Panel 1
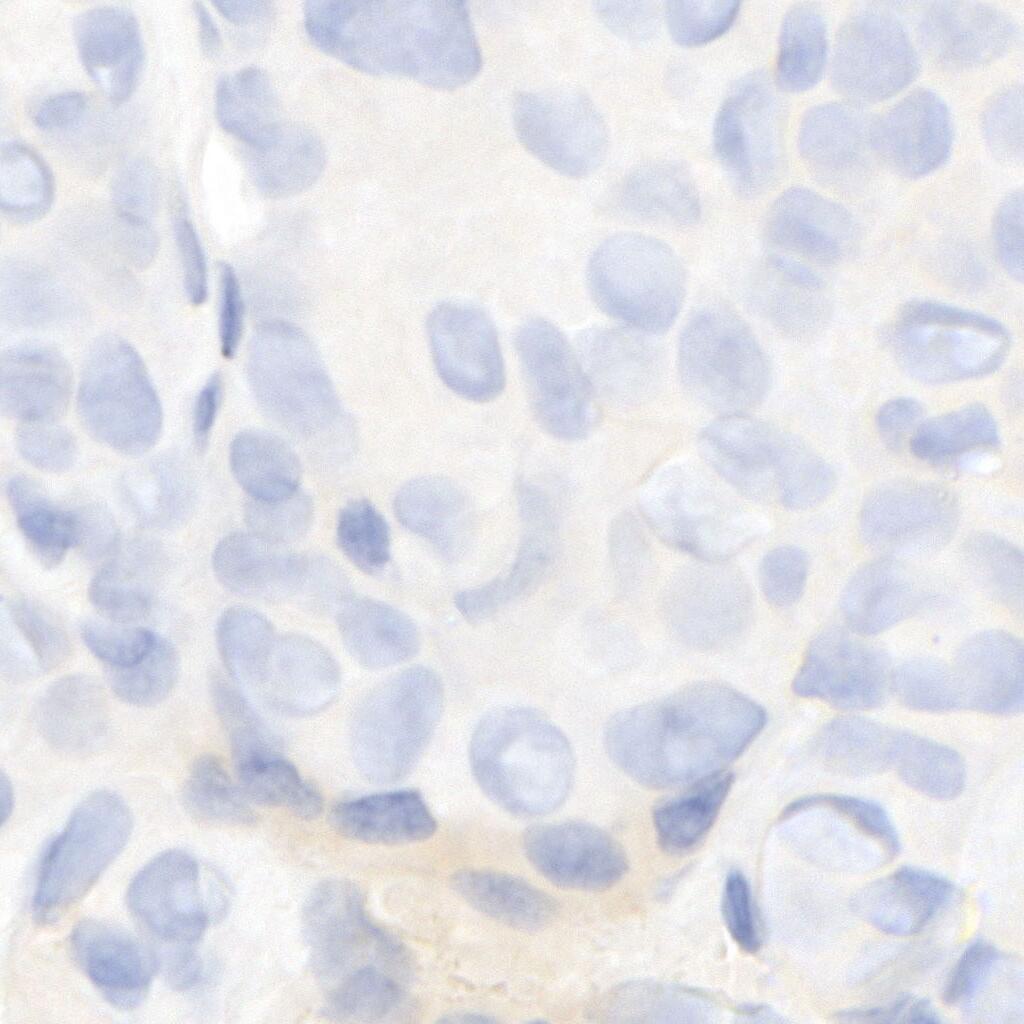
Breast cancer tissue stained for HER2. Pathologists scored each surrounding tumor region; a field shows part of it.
IHC score of the tumor region: 0 (negative). One field does not decide a patient's score, which is read over all tumor cells in the specimen.
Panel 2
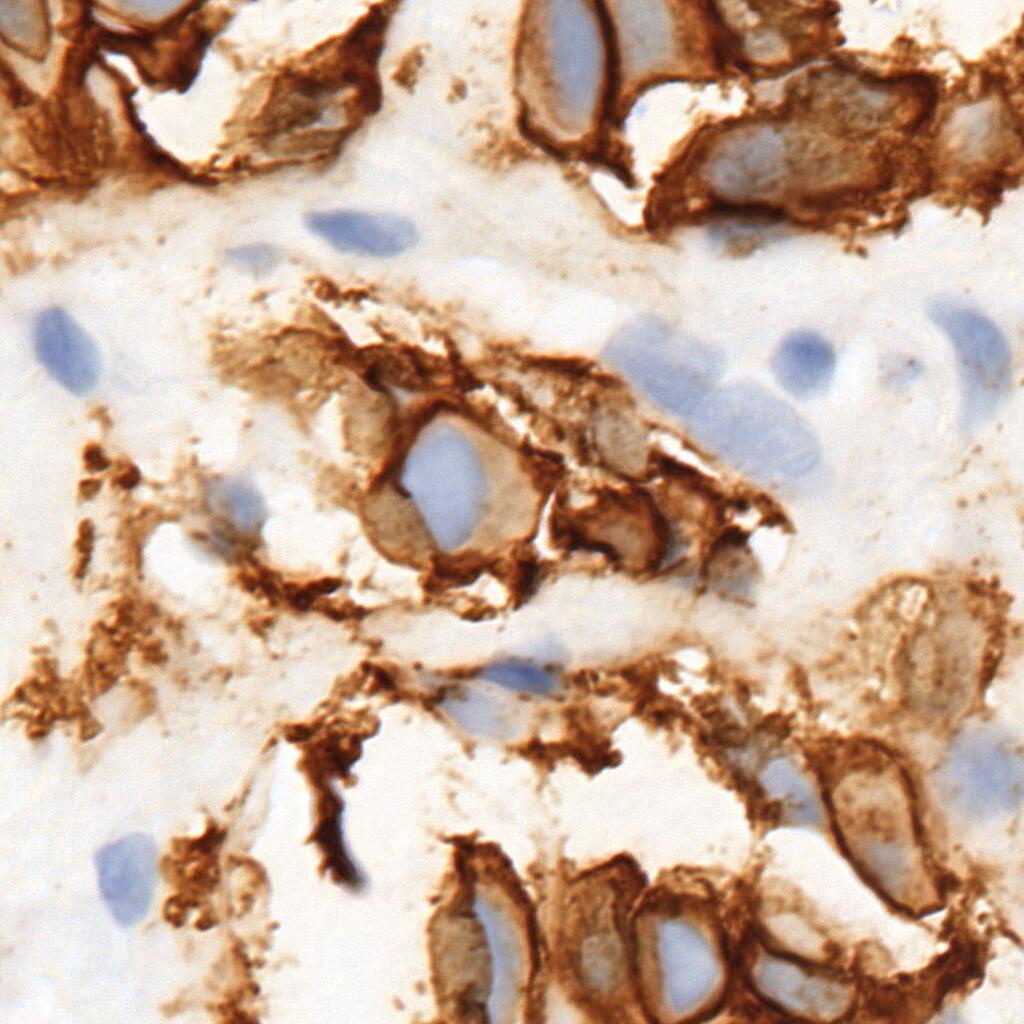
The region scores 3+, a score defined as intense, complete circumferential membrane staining in over 10% of tumor cells. The result is positive.
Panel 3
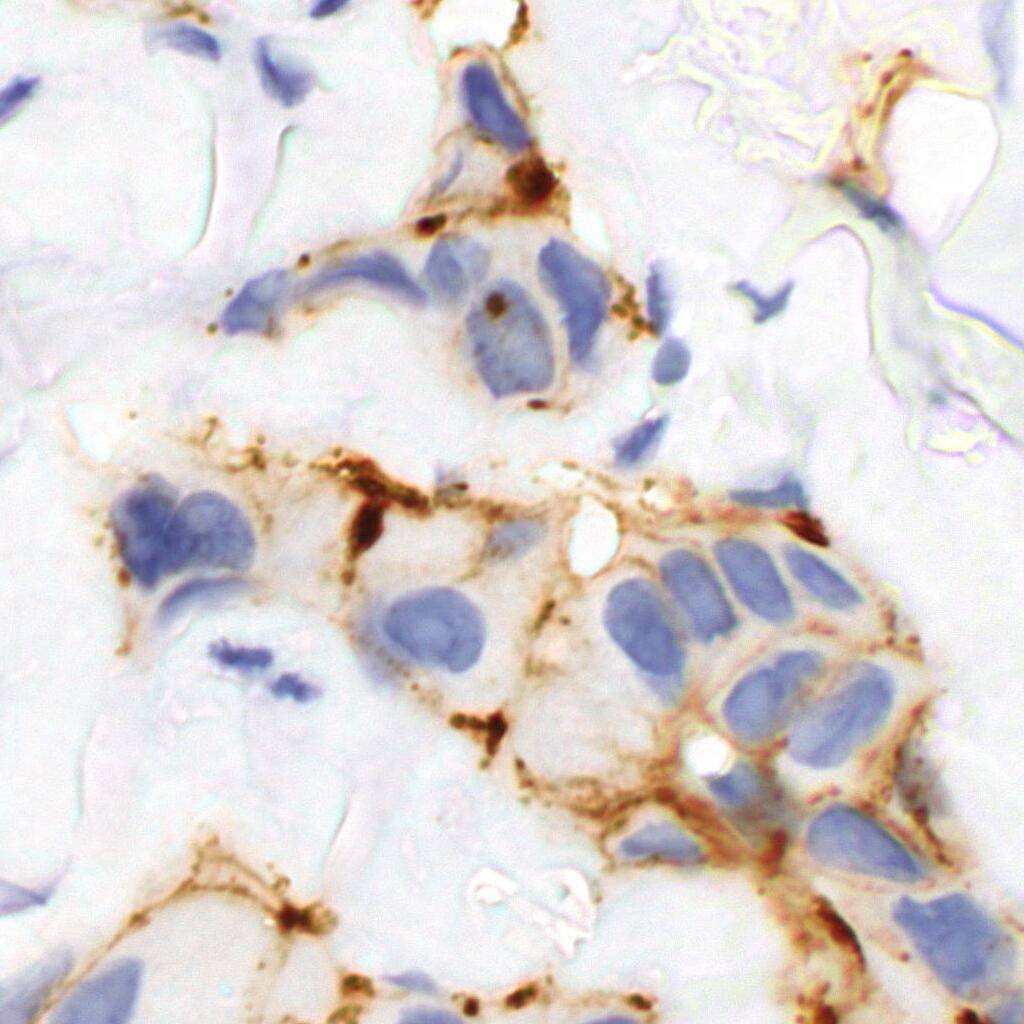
Region's HER2 IHC score: 1+ (negative).